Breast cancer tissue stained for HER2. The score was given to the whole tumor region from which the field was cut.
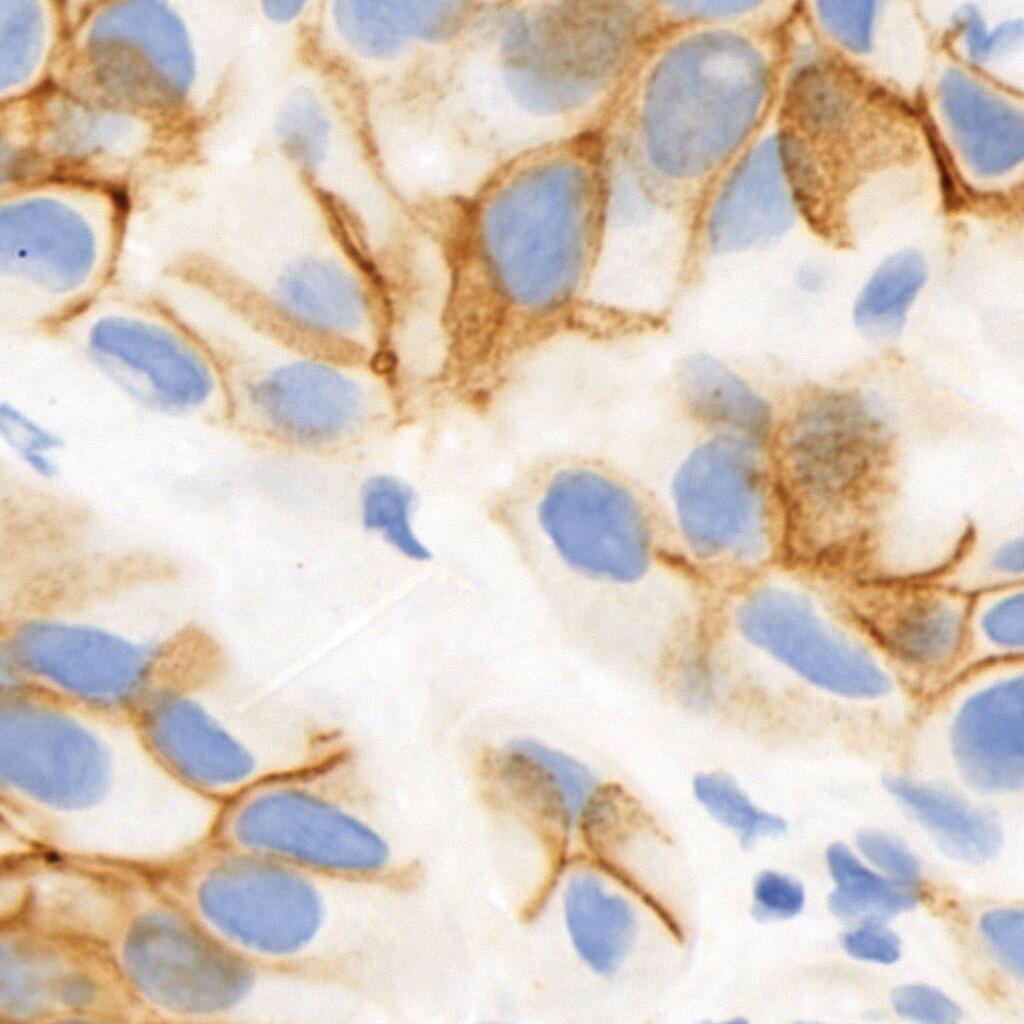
HER2 score of the region: 2+
Interpretation: equivocal. In situ hybridization is needed.